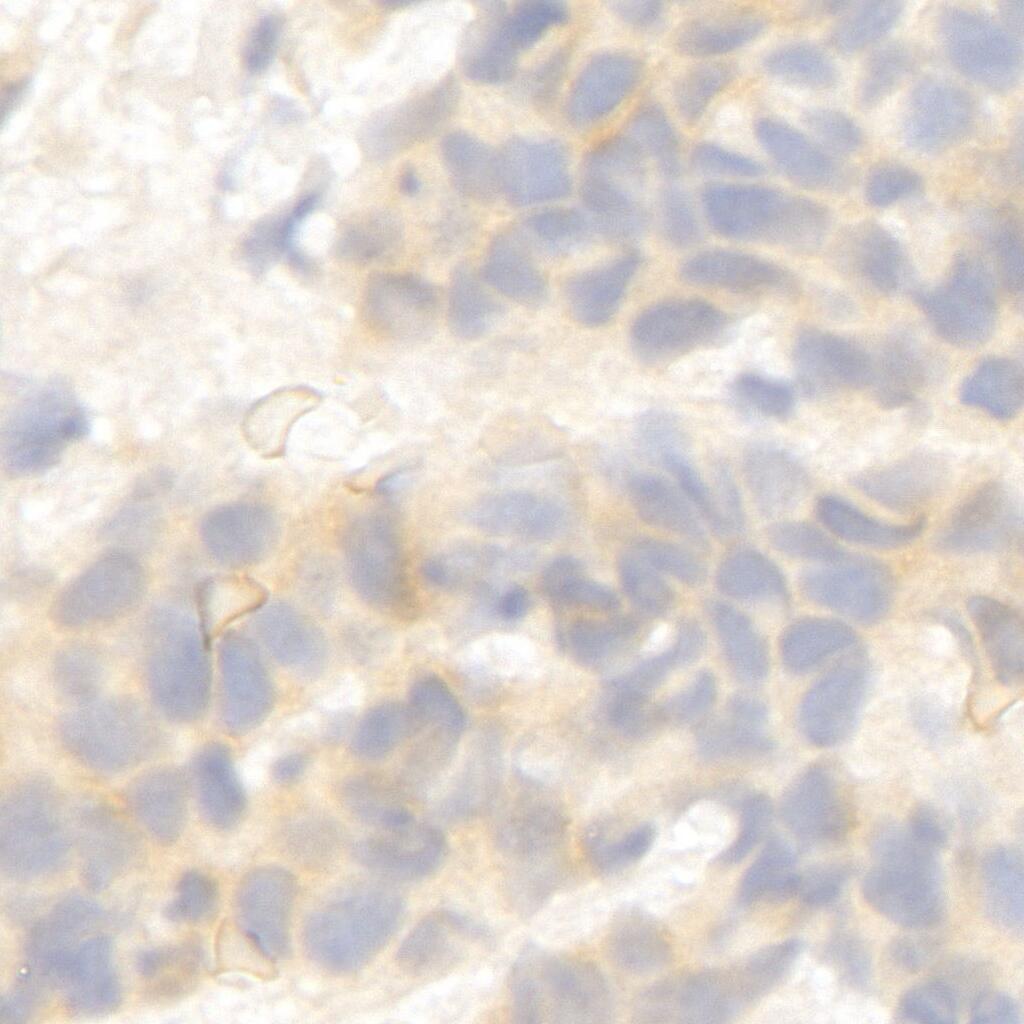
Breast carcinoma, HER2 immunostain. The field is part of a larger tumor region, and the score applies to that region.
The region scores 0, which is negative.